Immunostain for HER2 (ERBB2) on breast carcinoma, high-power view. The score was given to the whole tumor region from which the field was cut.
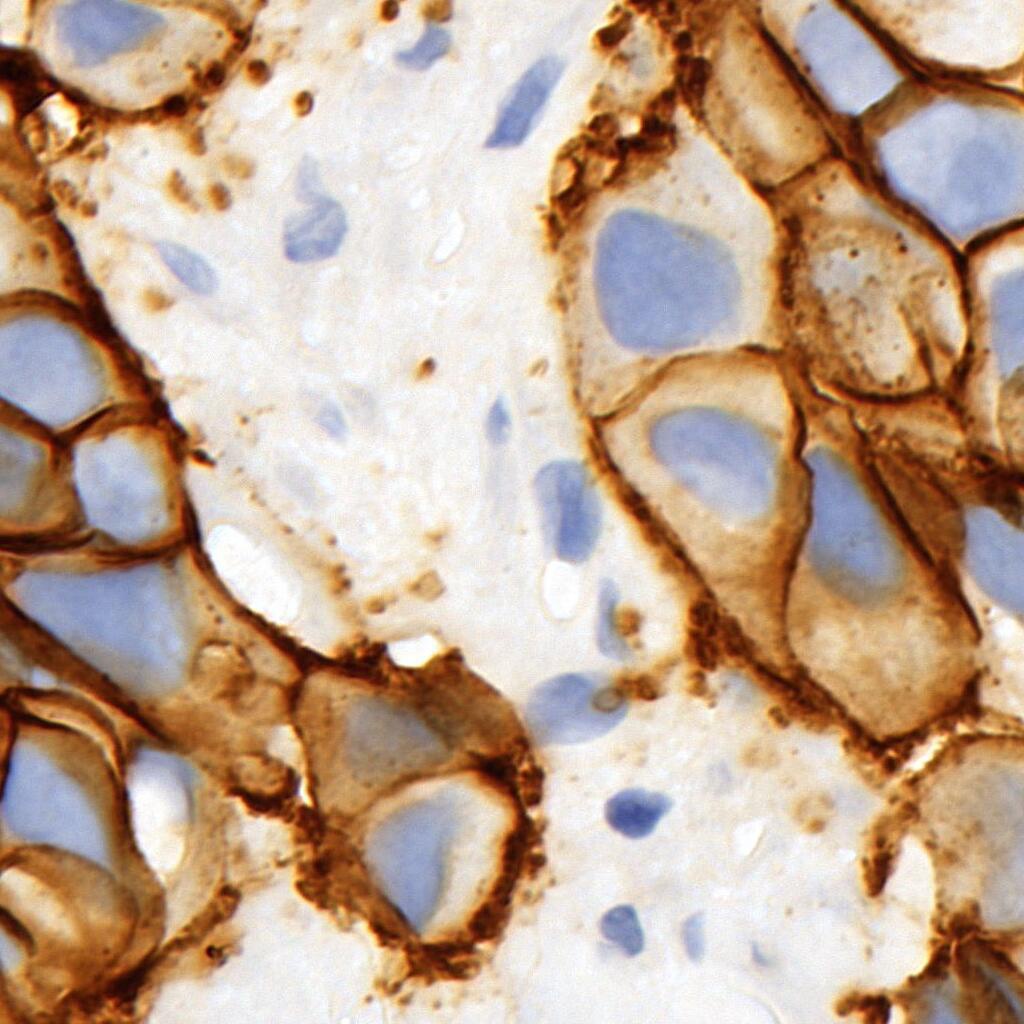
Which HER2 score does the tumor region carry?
The region scores 3+, a score defined as intense, complete circumferential membrane staining in over 10% of tumor cells. The result is positive.